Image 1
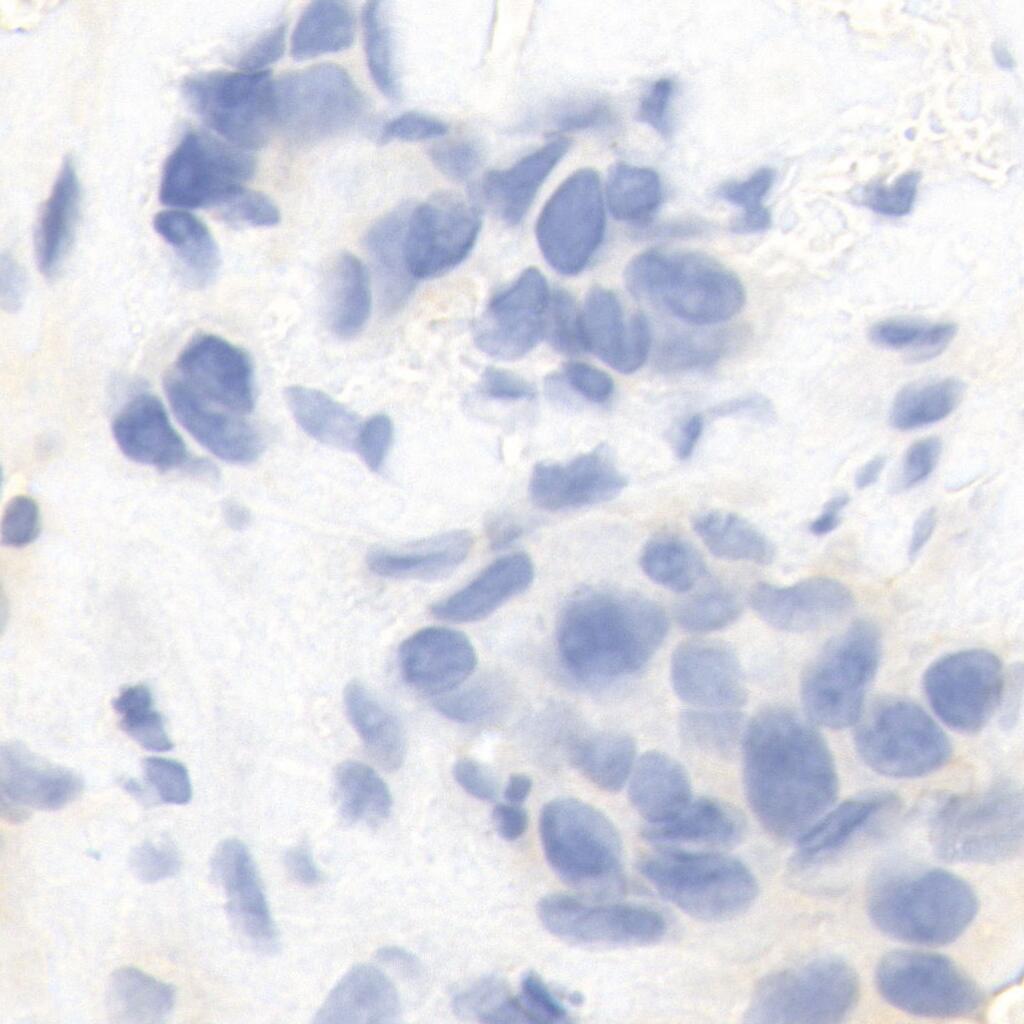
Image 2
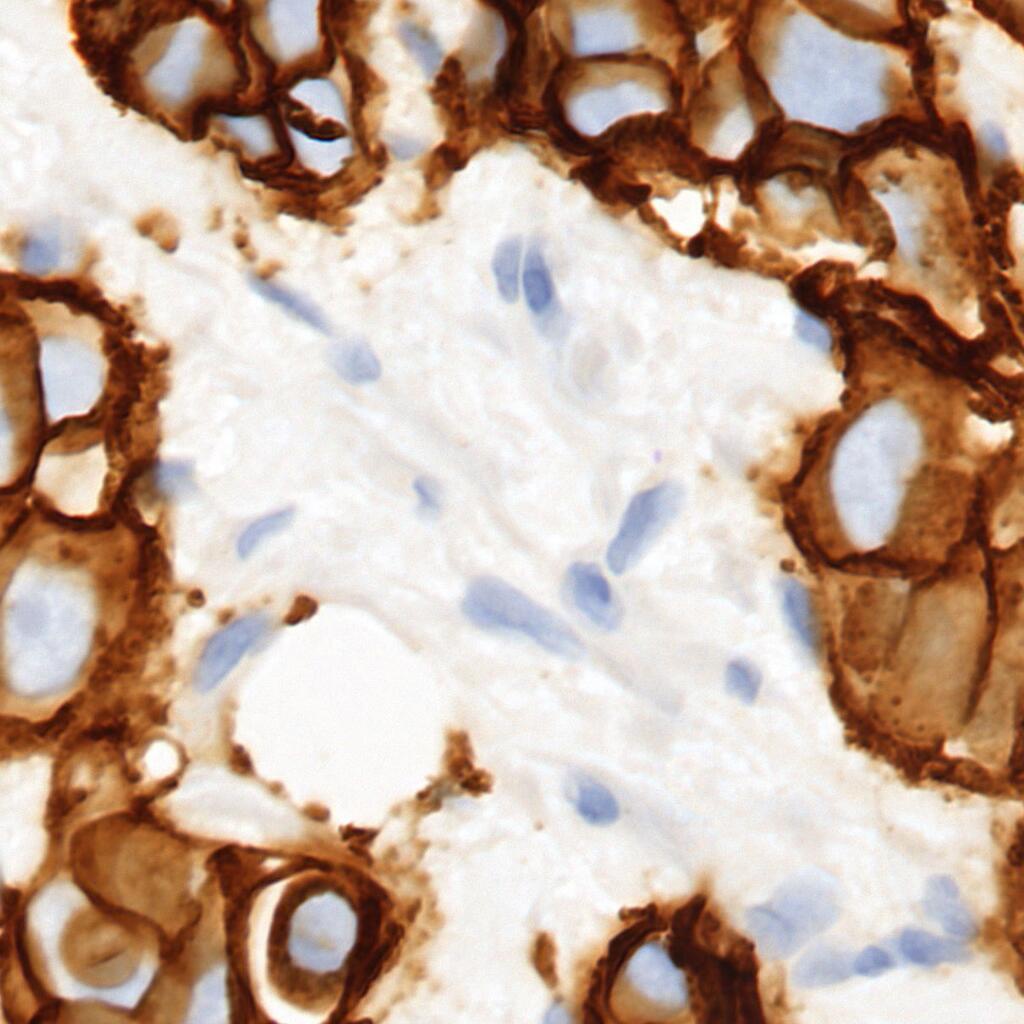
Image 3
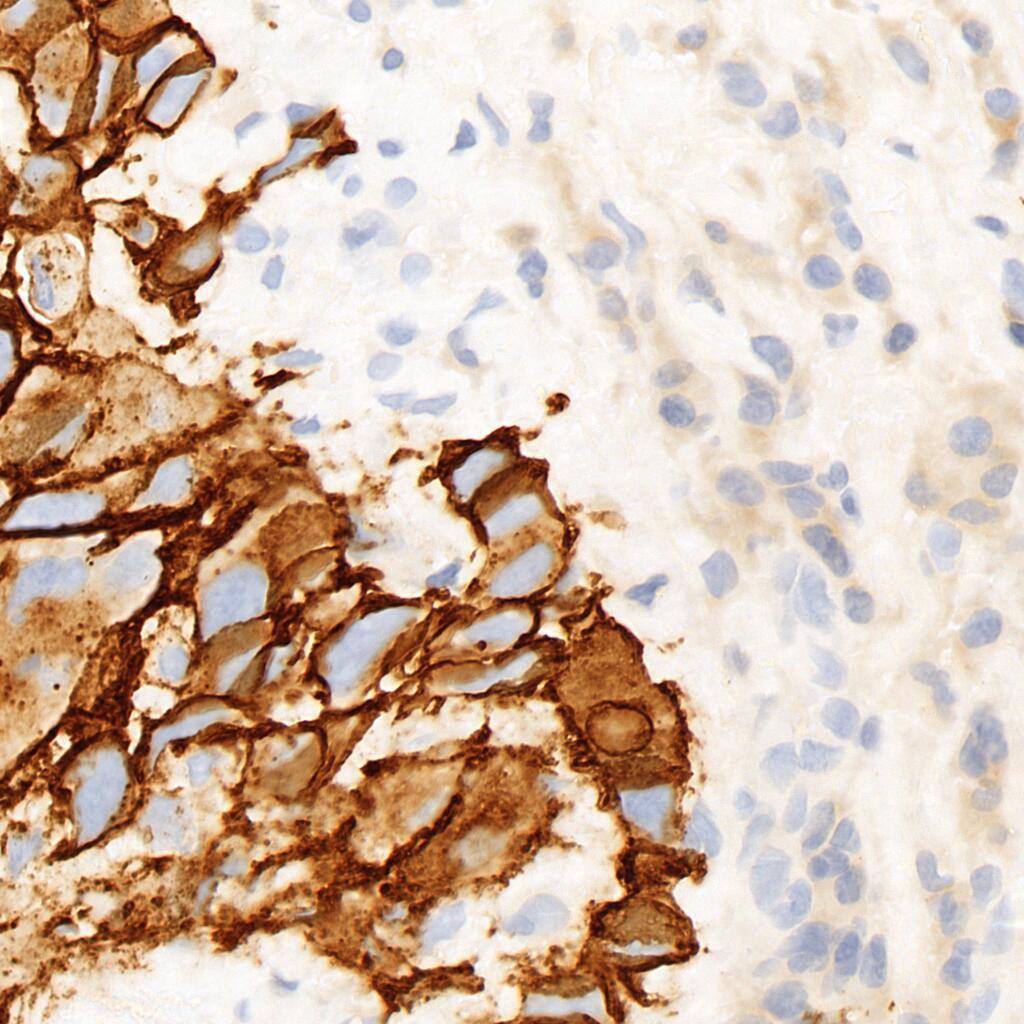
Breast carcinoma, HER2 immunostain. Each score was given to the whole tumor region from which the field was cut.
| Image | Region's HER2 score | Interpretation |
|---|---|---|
| 1 | 0 | negative |
| 2 | 3+ | positive |
| 3 | 3+ | positive |